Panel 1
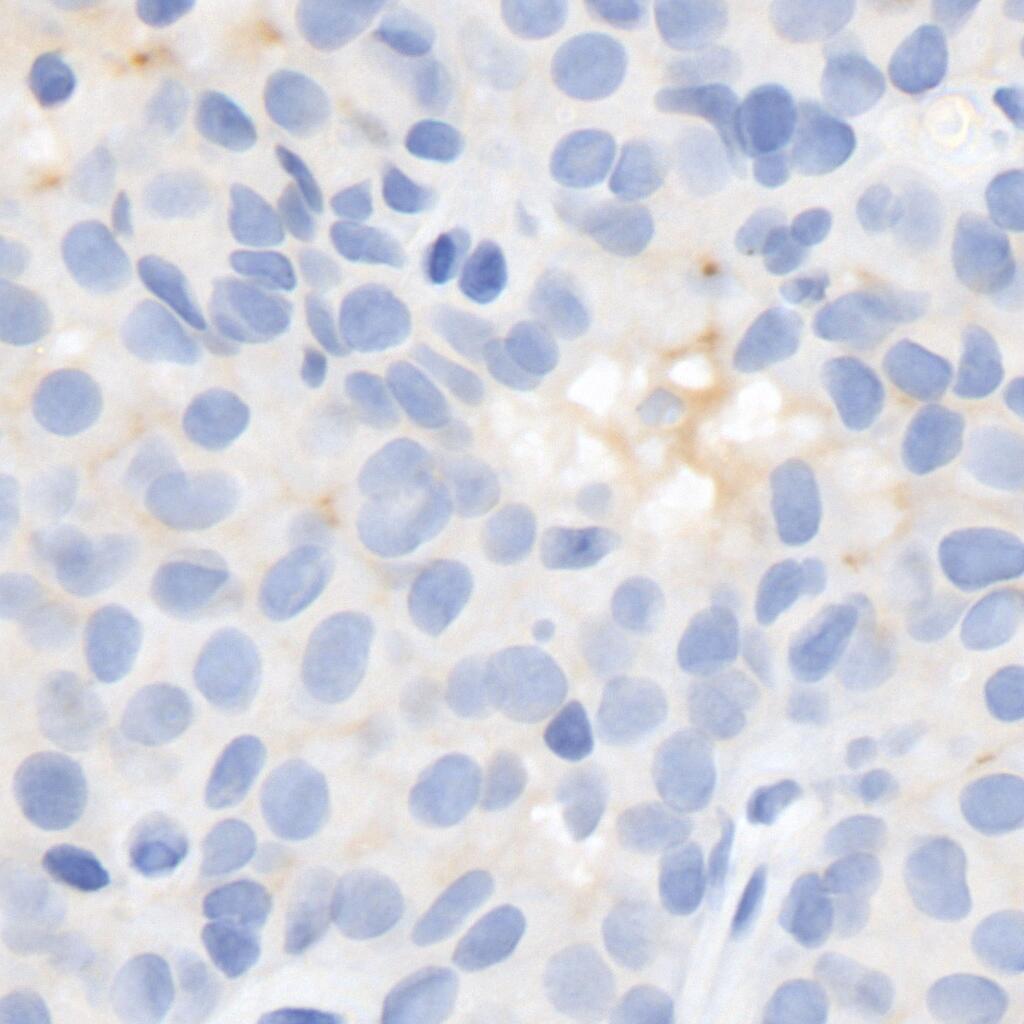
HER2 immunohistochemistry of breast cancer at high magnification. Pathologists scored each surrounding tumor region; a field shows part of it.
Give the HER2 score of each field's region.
The region scores 0, which is negative.
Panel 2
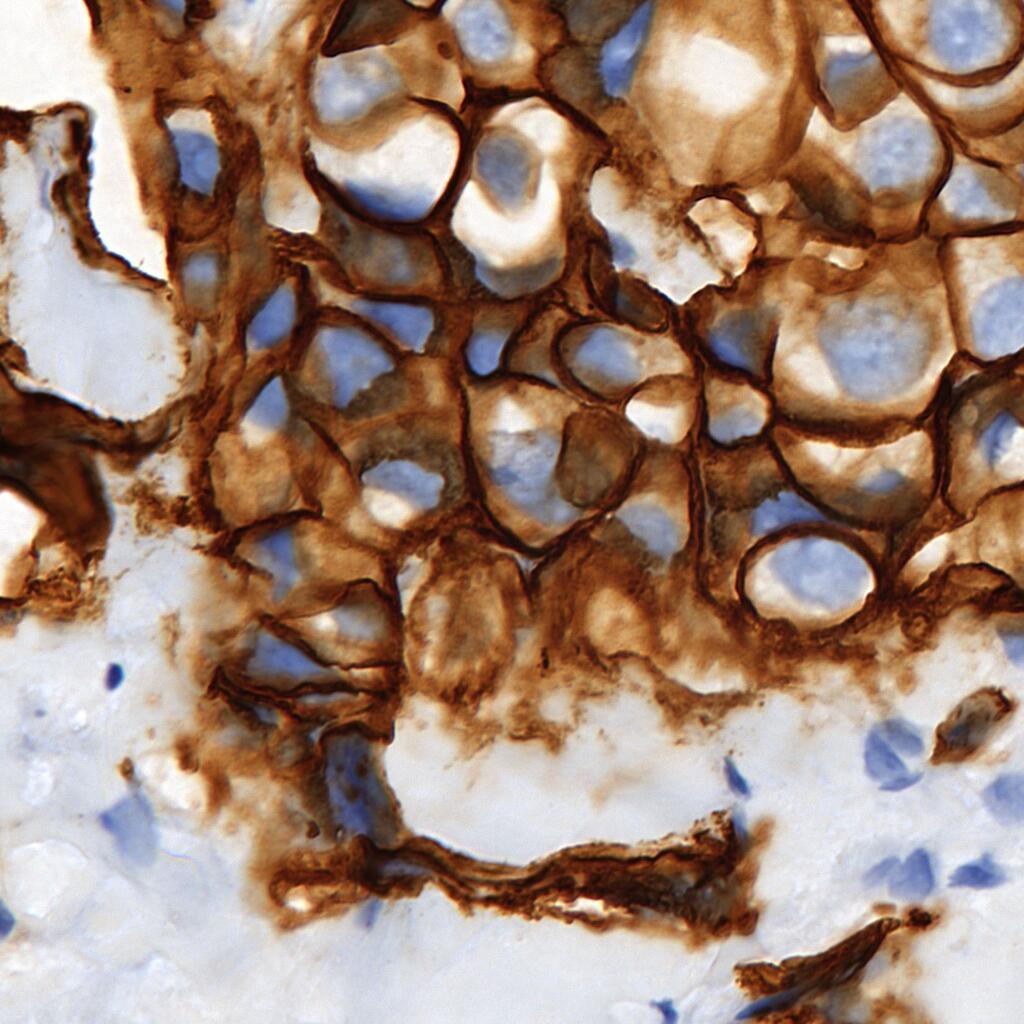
The region is positive for HER2 by immunohistochemistry (score 3+).